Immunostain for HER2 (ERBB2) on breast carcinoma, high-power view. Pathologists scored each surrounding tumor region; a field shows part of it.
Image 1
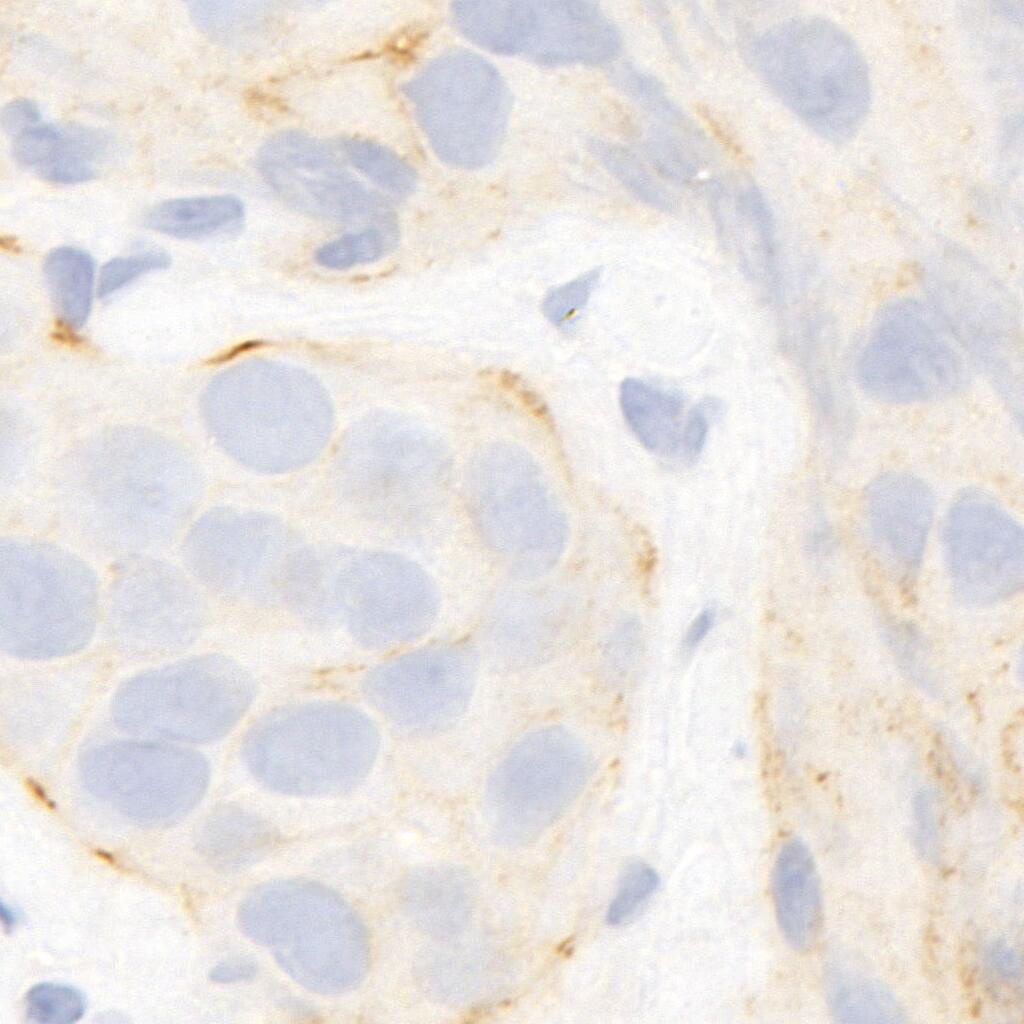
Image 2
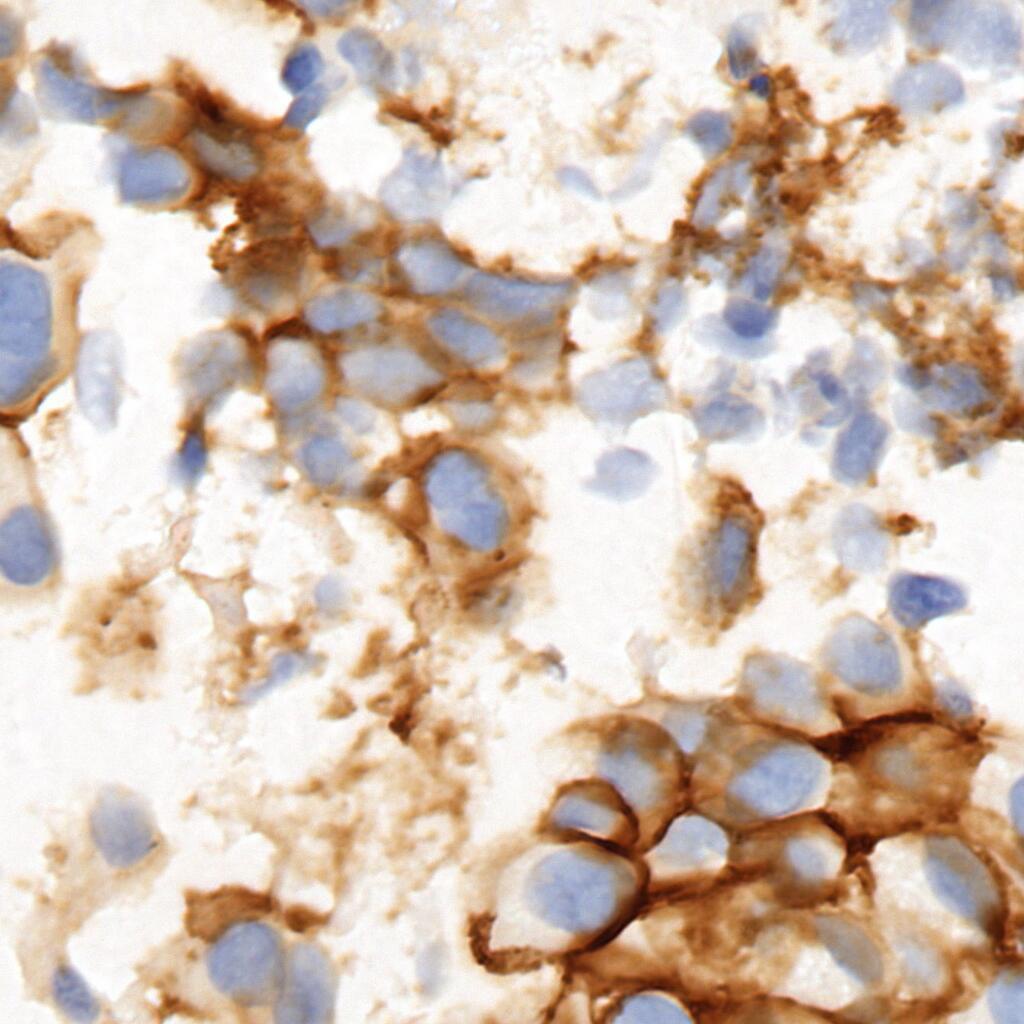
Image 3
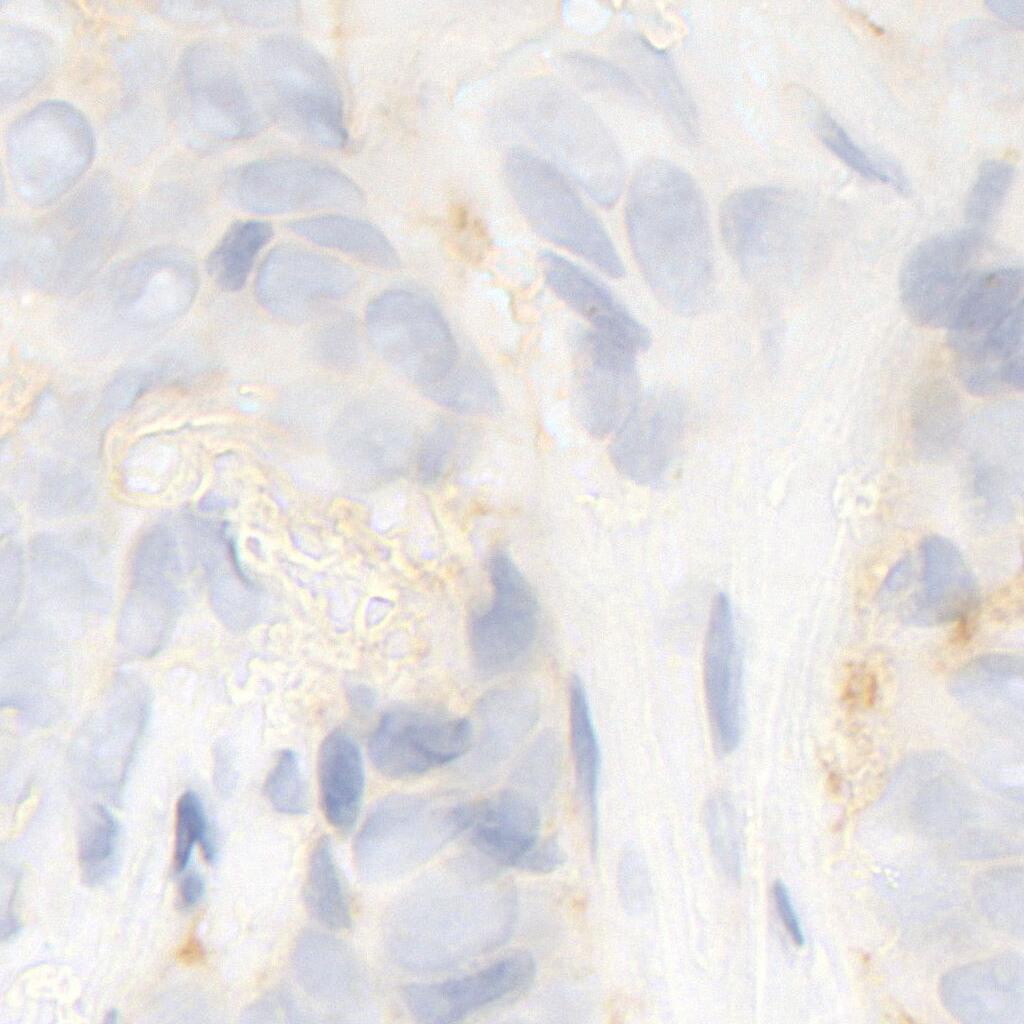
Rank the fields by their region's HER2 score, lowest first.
Image 3 (0), Image 1 (1+), Image 2 (3+).
Image 1: negative.
Image 2: positive.
Image 3: negative.